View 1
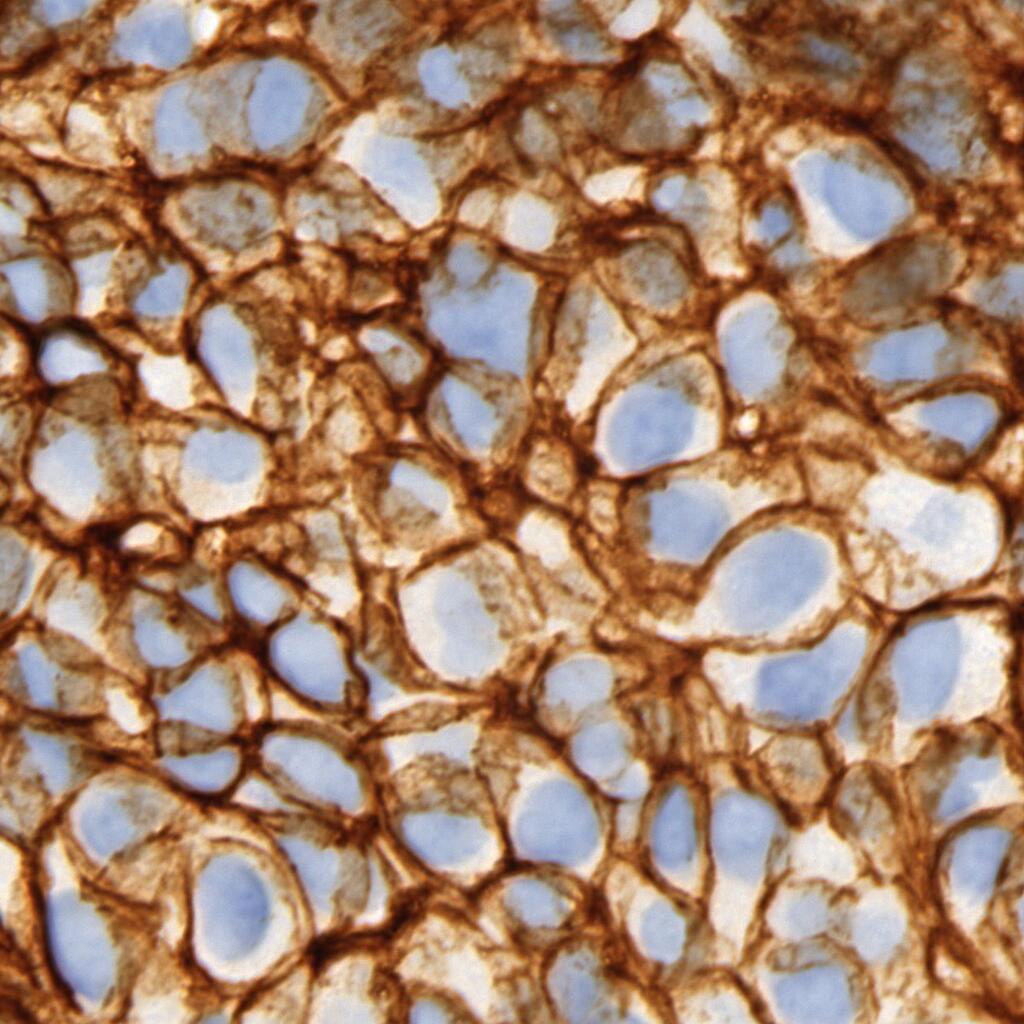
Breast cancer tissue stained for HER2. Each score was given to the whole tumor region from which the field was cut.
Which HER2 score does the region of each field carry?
The region scores 3+, which is positive. A patient's HER2 score is read over the whole tumor, not one field.
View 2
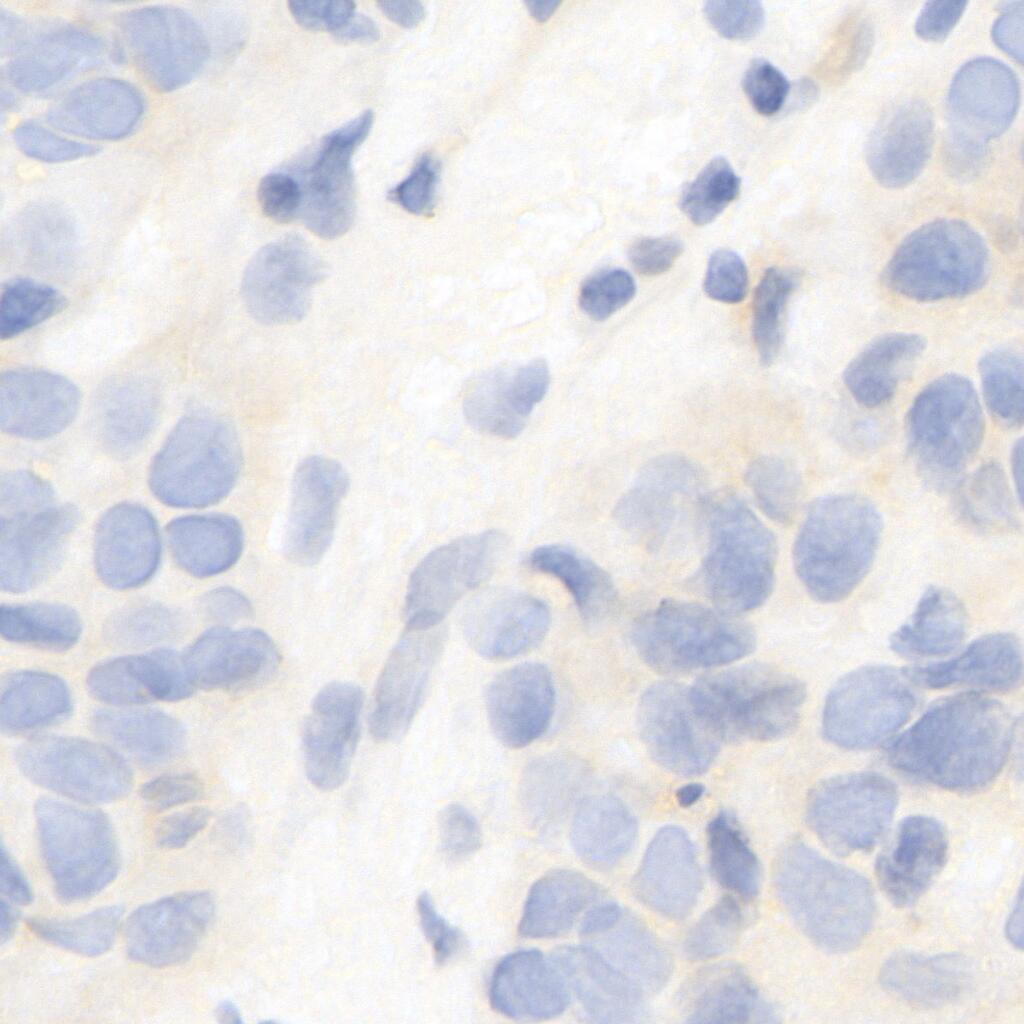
The region scores 0, which is negative.
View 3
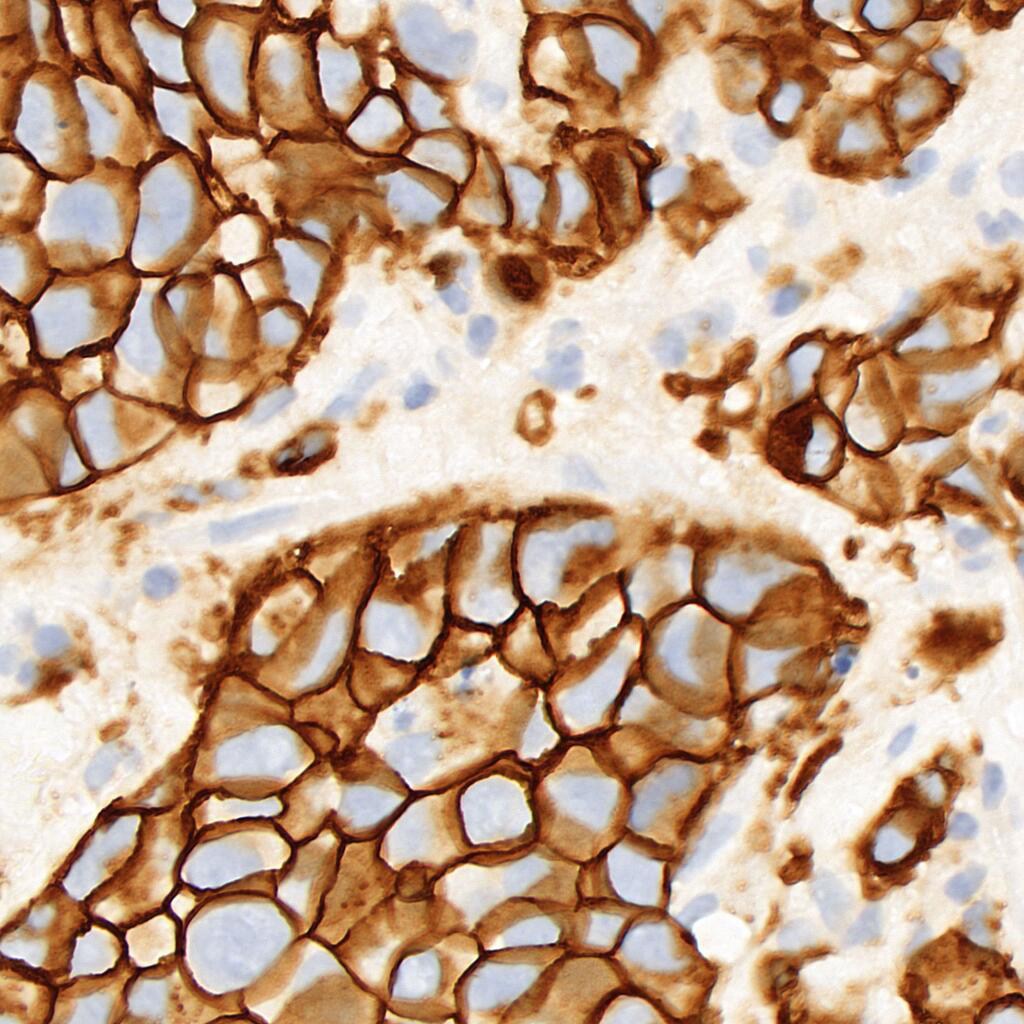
The region is positive for HER2 by immunohistochemistry (score 3+).